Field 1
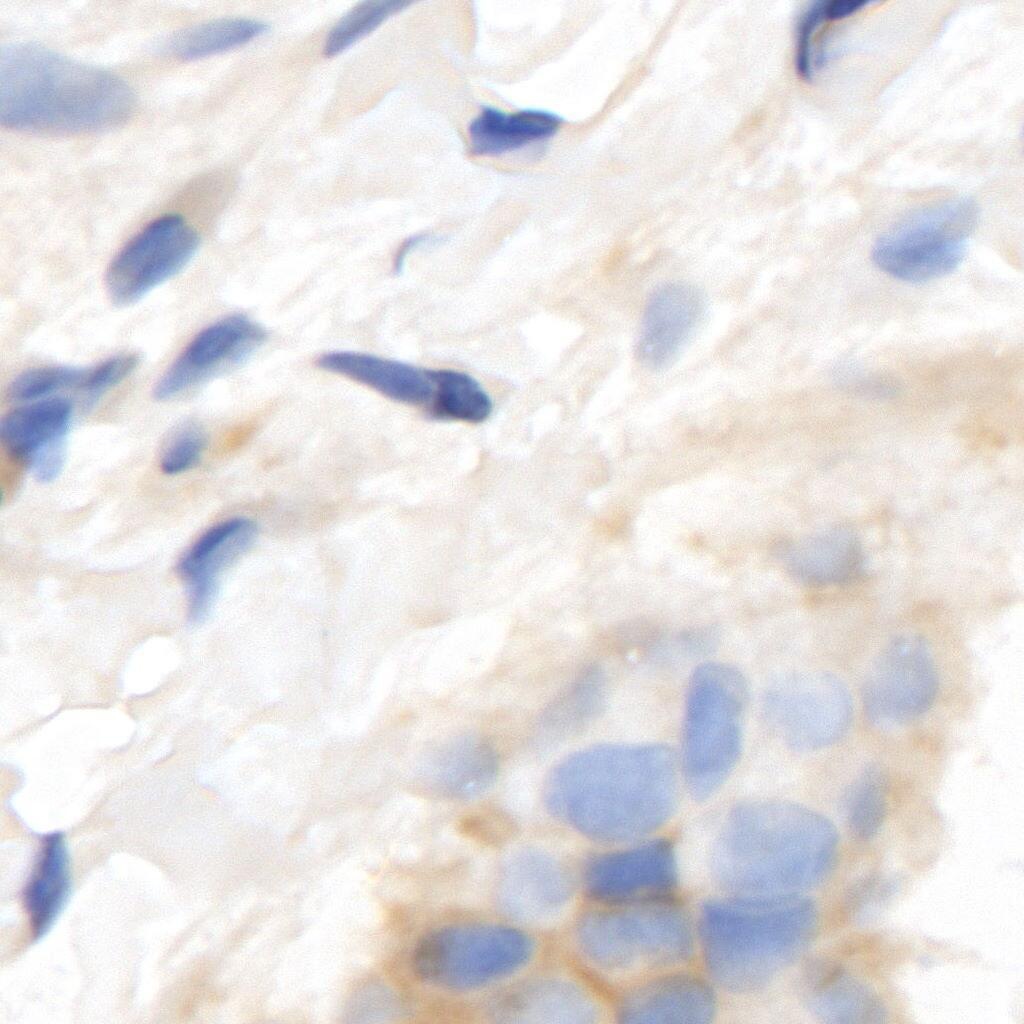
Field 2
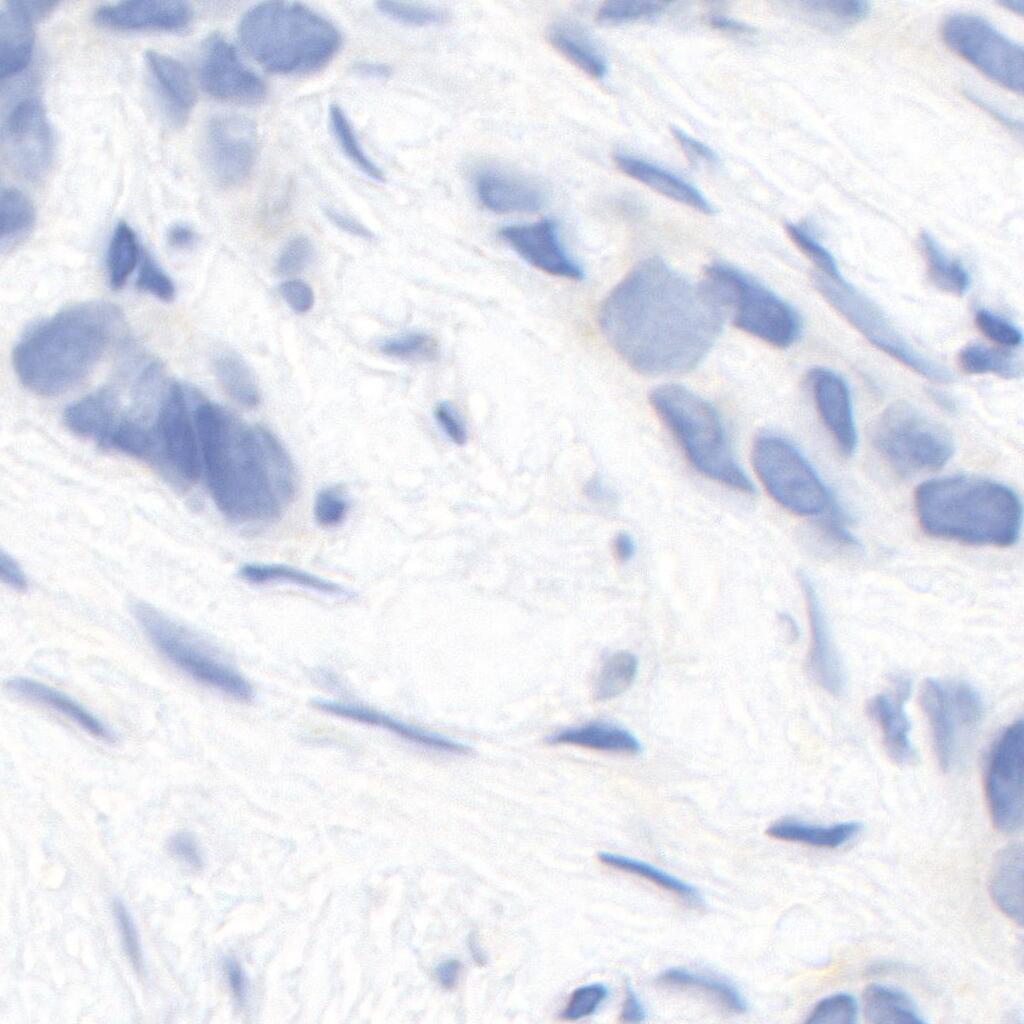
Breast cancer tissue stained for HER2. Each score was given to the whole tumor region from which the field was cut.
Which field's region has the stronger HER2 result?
The region of Field 1 (1+) scores higher than the region of Field 2 (0).
Field 1: negative.
Field 2: negative.